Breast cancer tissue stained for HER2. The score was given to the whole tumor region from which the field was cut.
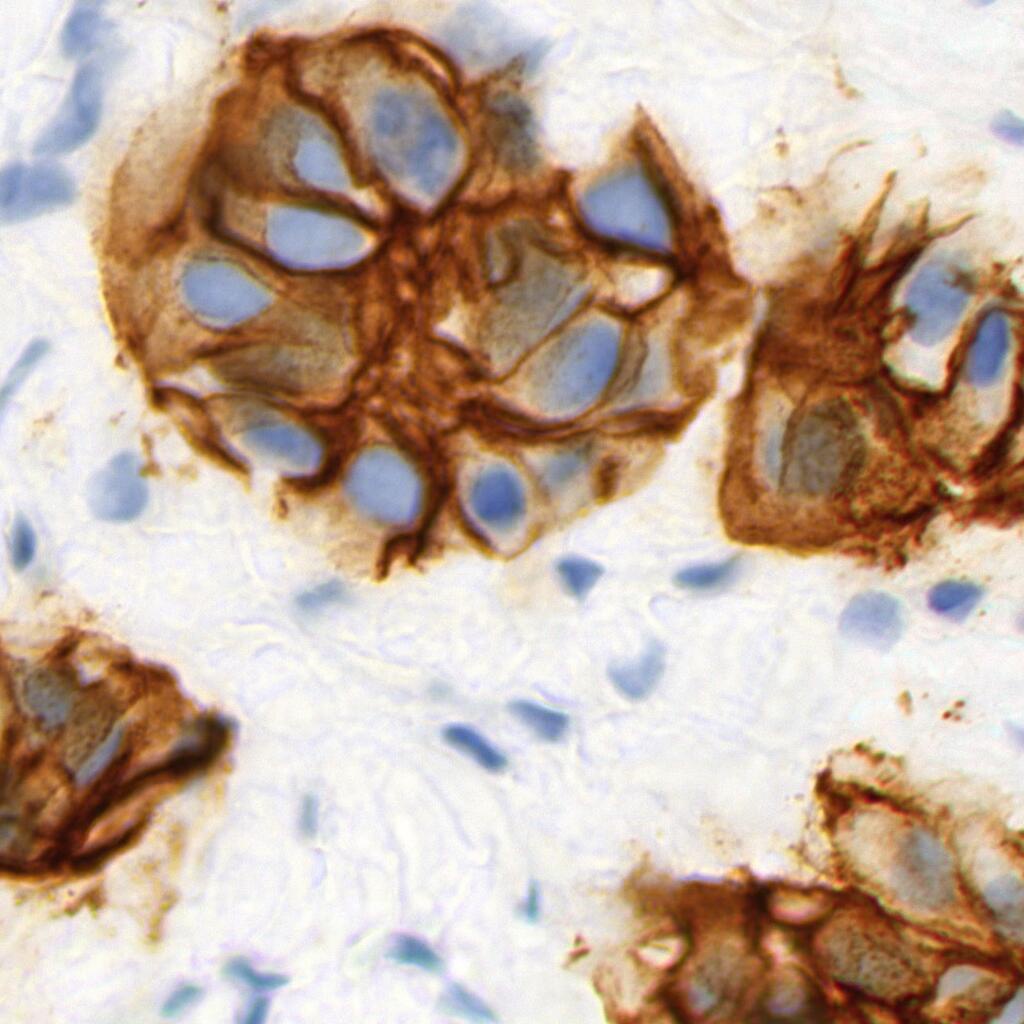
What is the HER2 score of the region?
The region is positive for HER2 by immunohistochemistry (score 3+).